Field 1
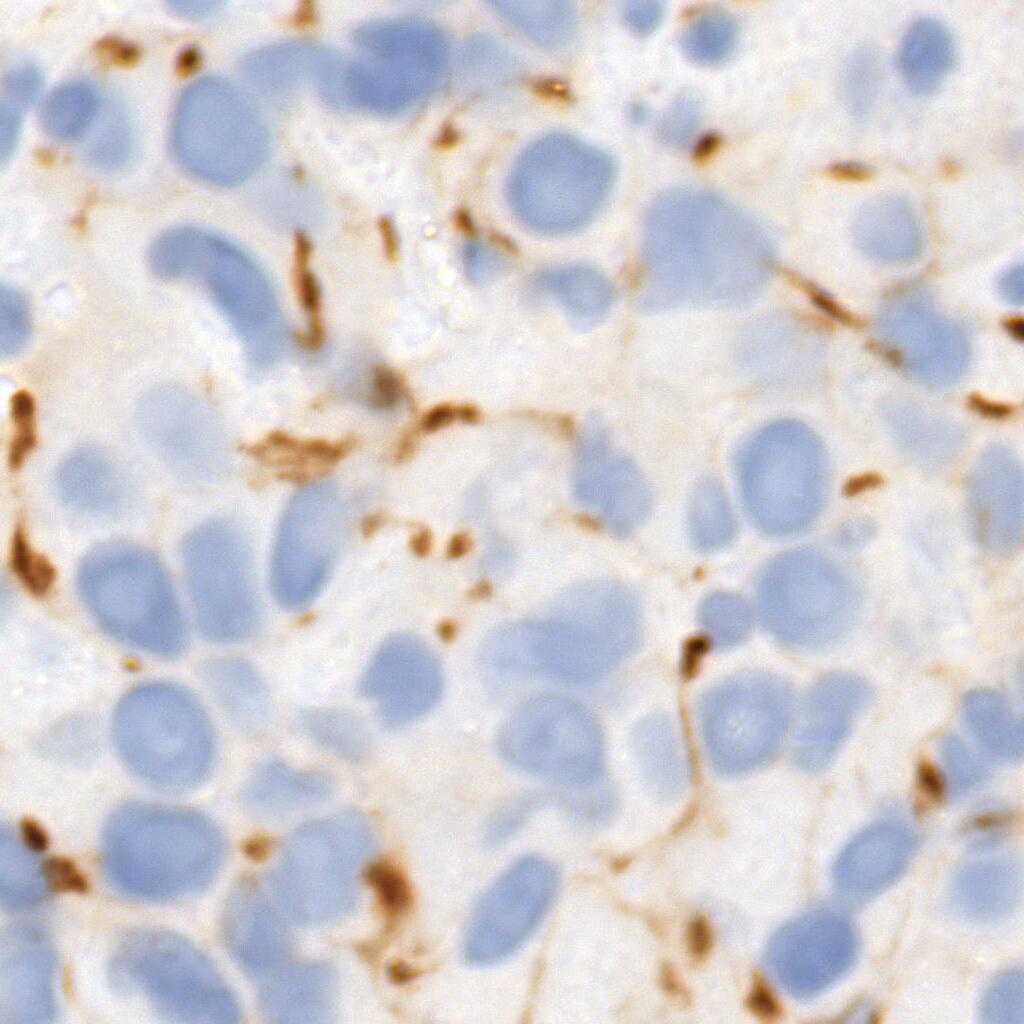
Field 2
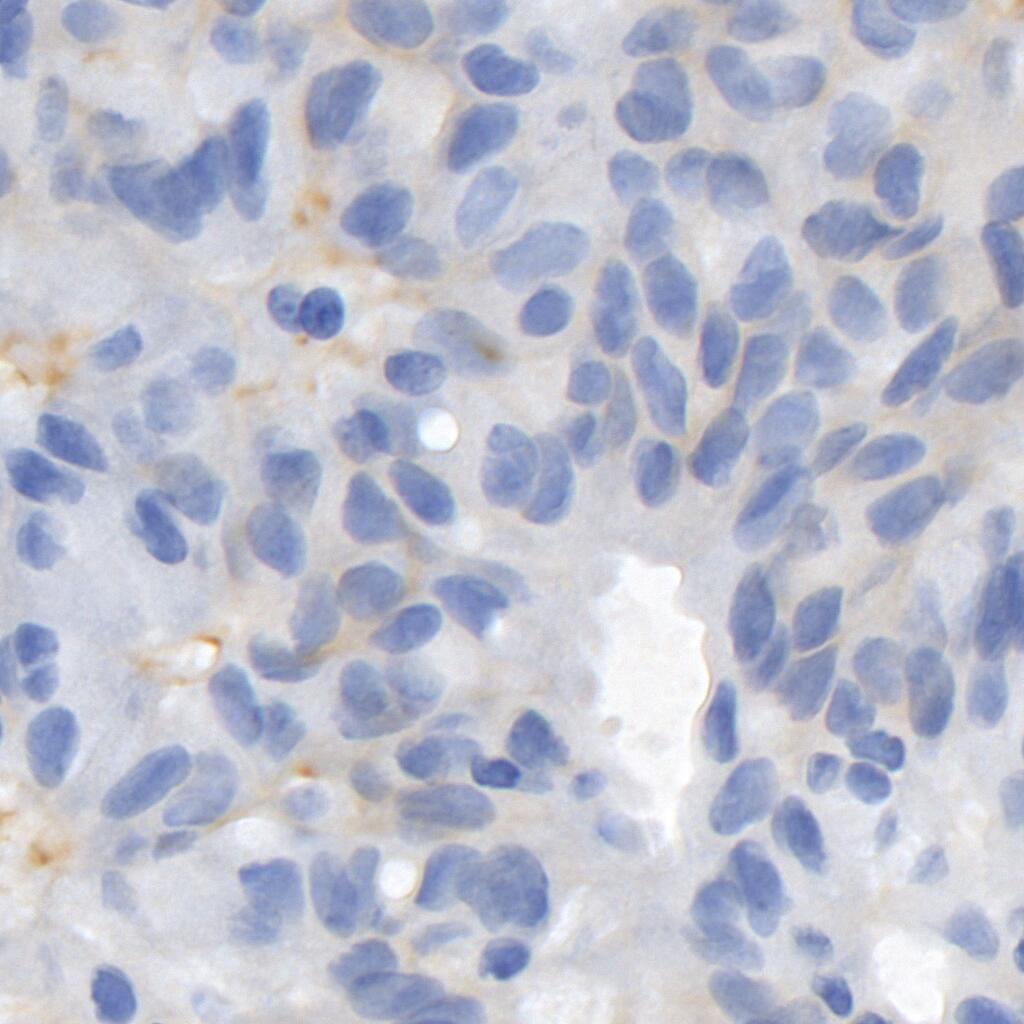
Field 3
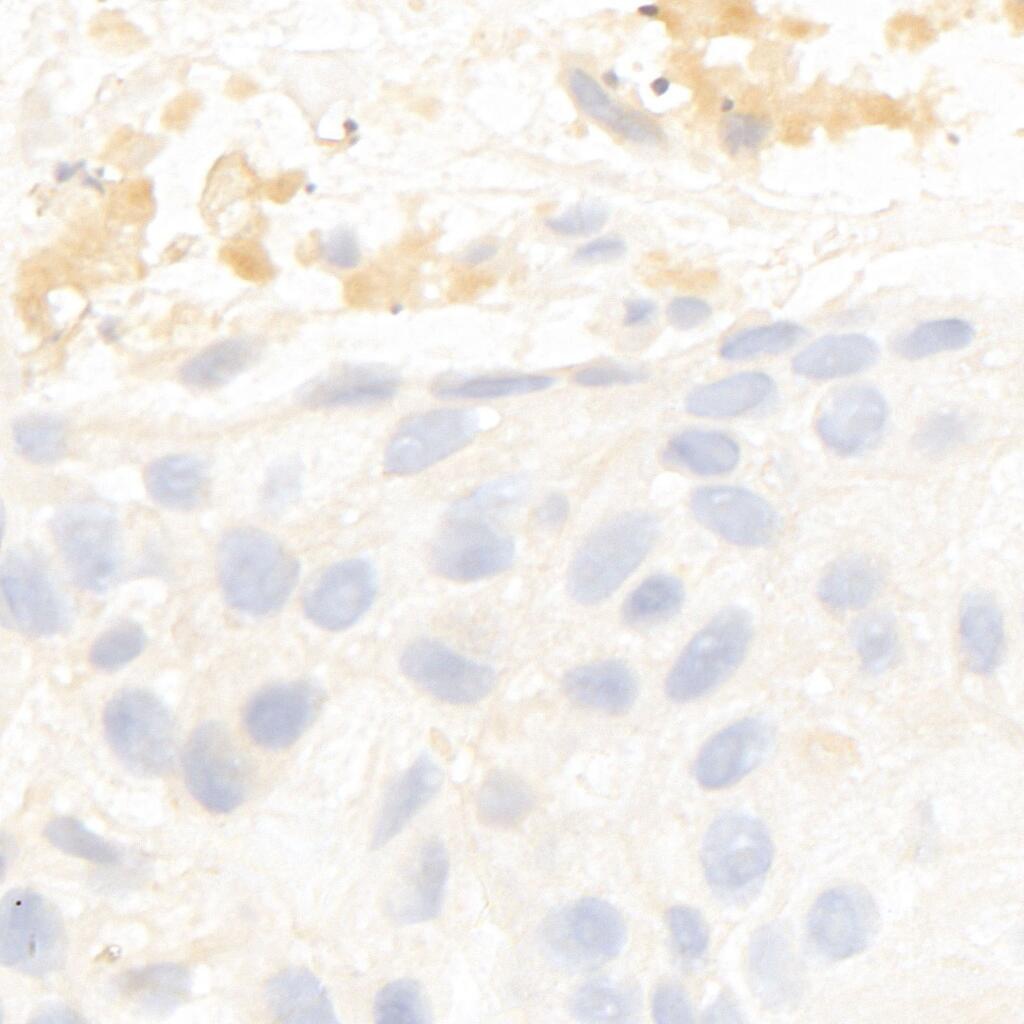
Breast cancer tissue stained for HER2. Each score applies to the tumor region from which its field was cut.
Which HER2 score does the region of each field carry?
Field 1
Region's HER2 IHC score: 1+, negative.
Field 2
The region scores 0, which is negative.
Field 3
Region's HER2 IHC score: 0 (negative).